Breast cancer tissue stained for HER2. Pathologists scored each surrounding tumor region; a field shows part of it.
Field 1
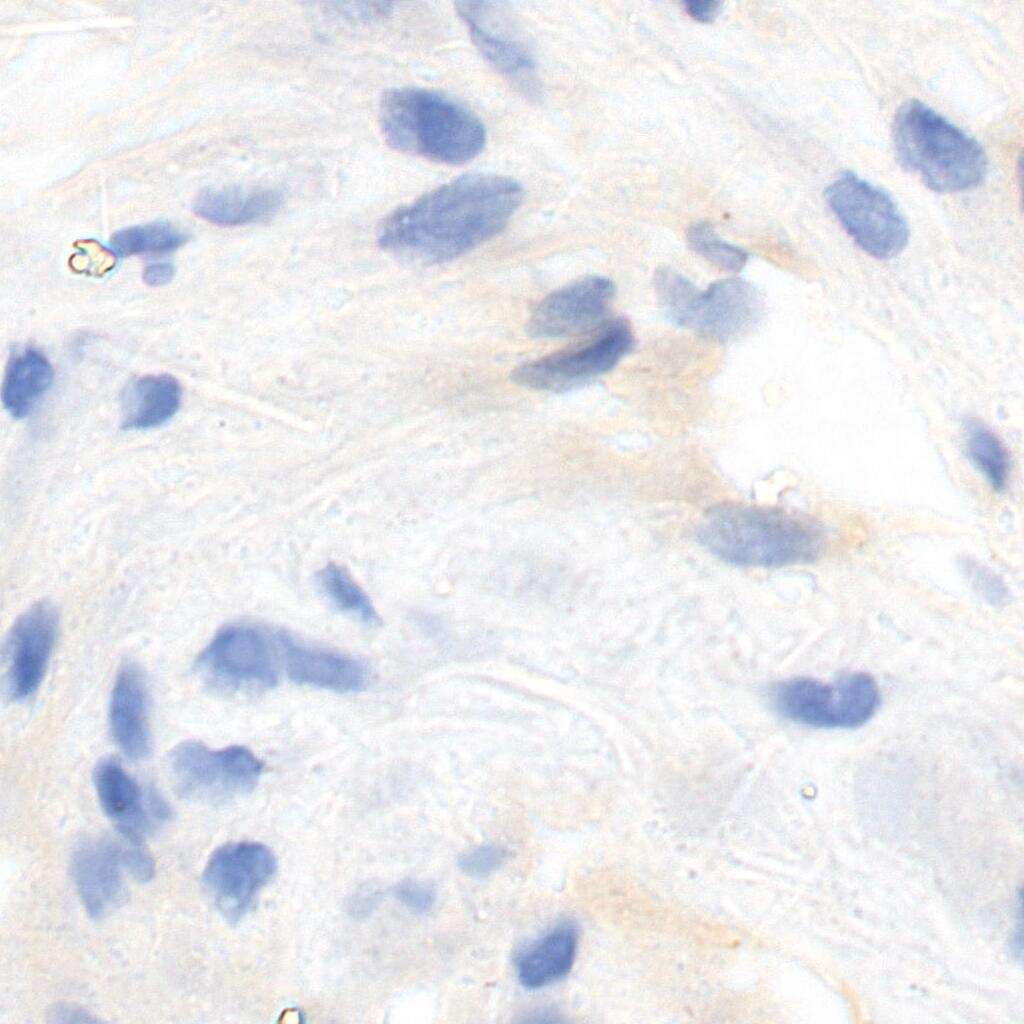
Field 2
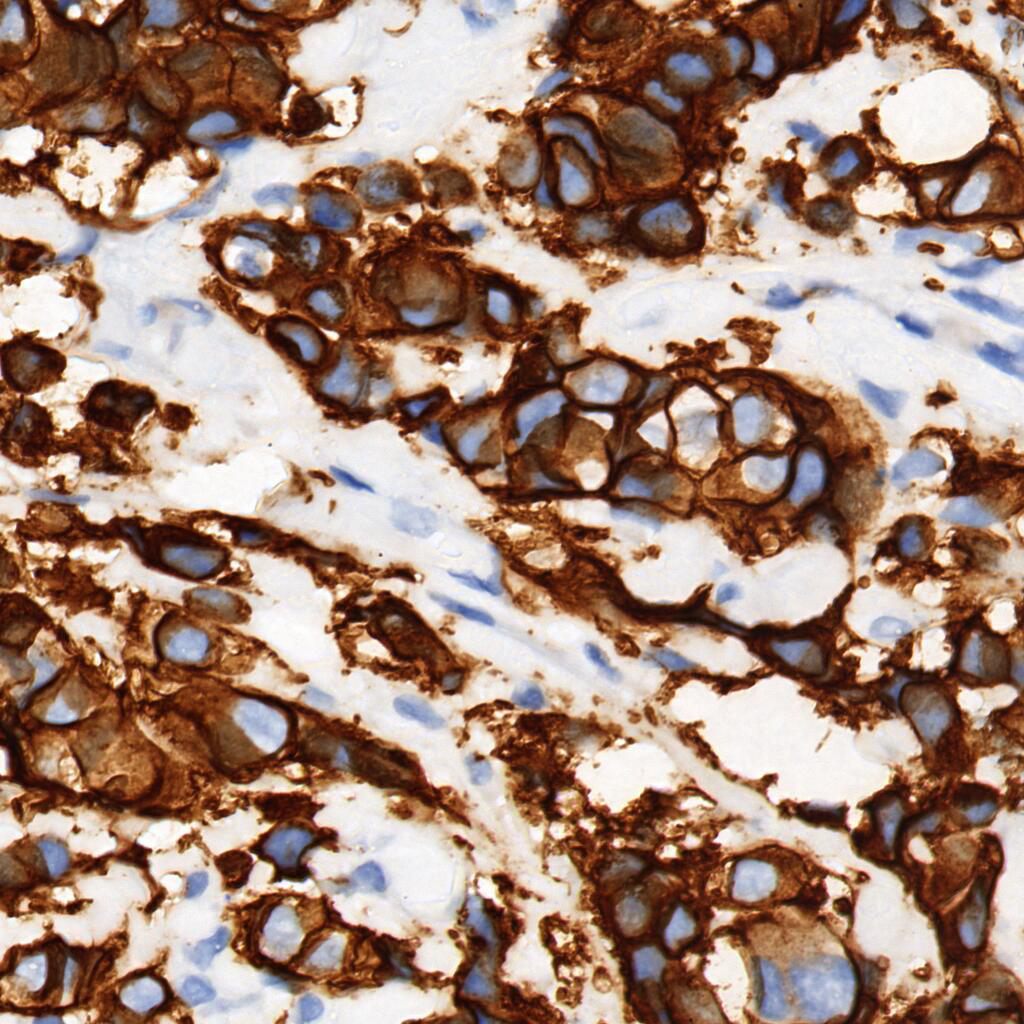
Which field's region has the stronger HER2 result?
The region of Field 2 (3+) scores higher than the region of Field 1 (0).
Field 1: negative.
Field 2: positive.